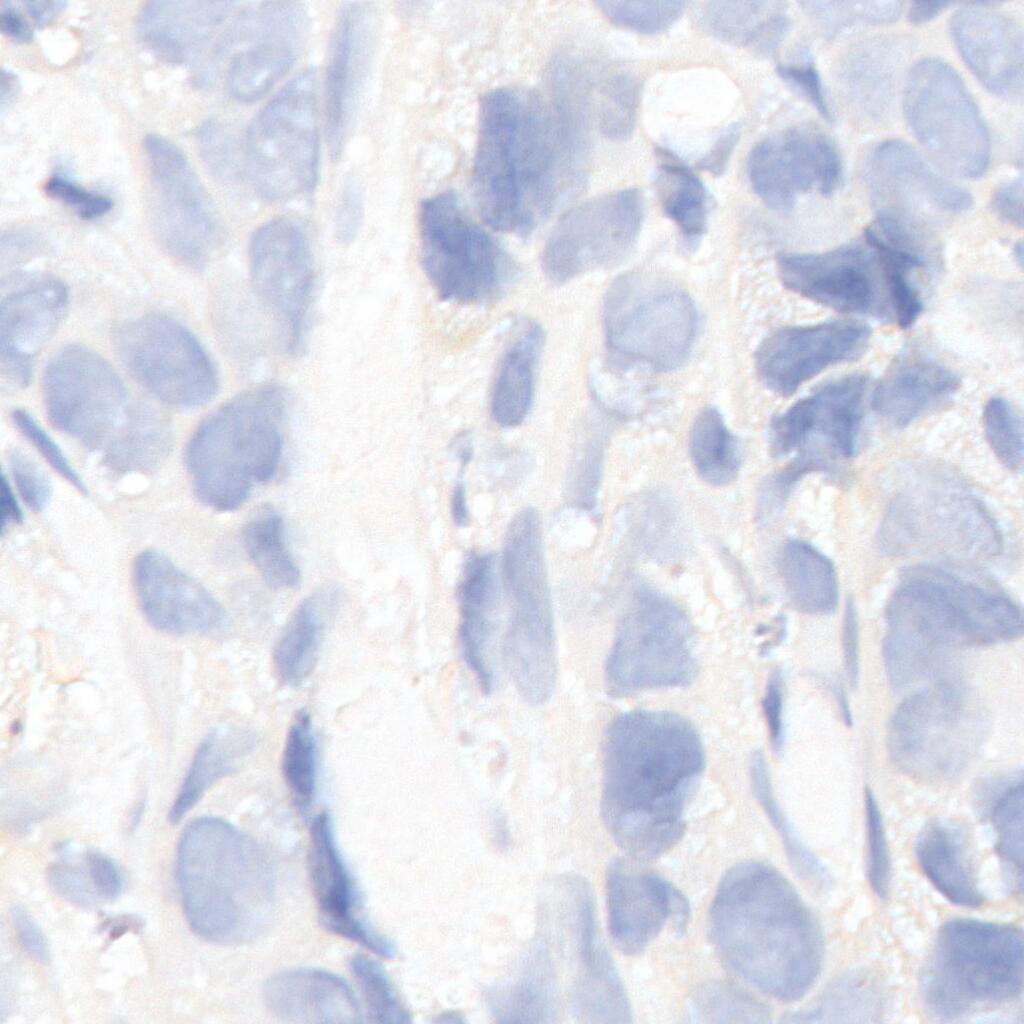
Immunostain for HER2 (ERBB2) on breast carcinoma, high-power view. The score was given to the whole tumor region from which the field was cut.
The region scores 0, which is negative. One field does not decide a patient's score, which is read over all tumor cells in the specimen.